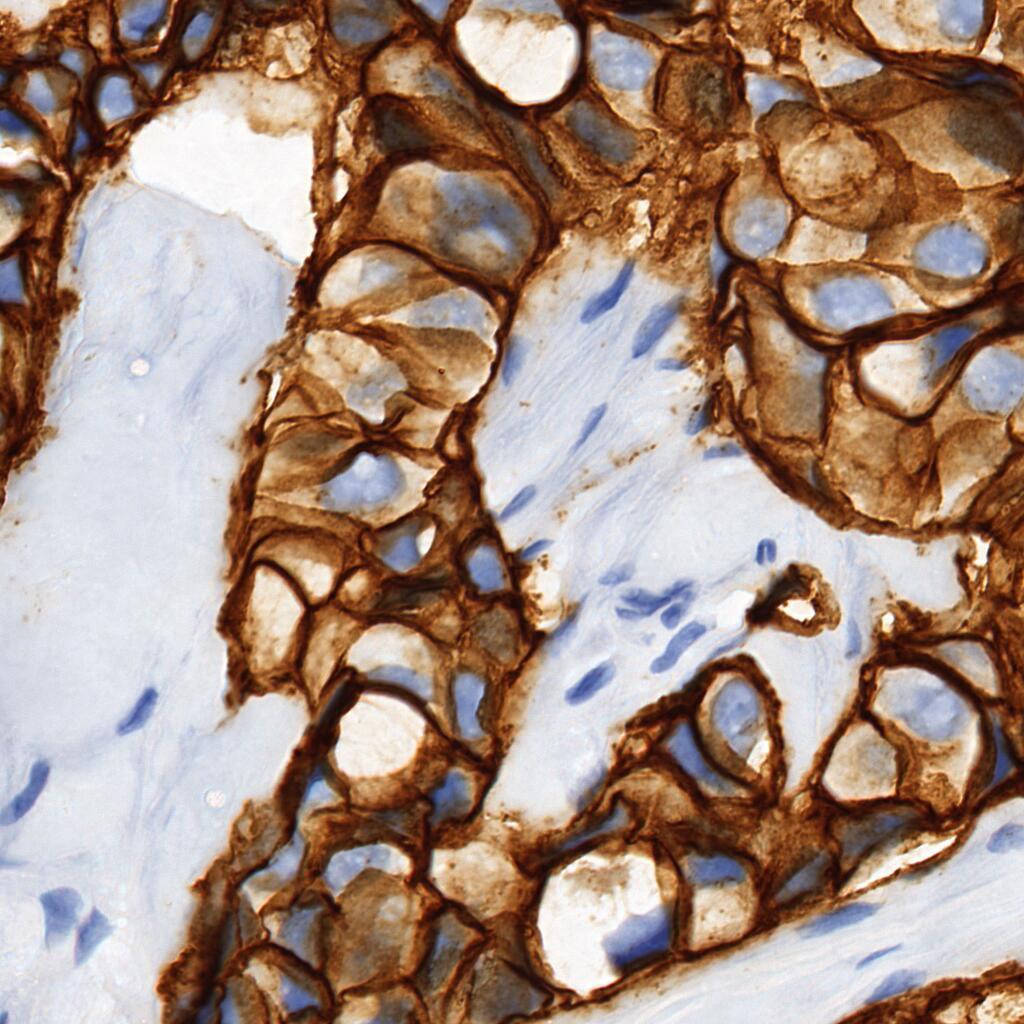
Breast carcinoma, HER2 immunostain.
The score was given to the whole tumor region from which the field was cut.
The region scores 3+, a score defined as strong, complete circumferential membrane staining in more than 10% of tumor cells. The result is positive.